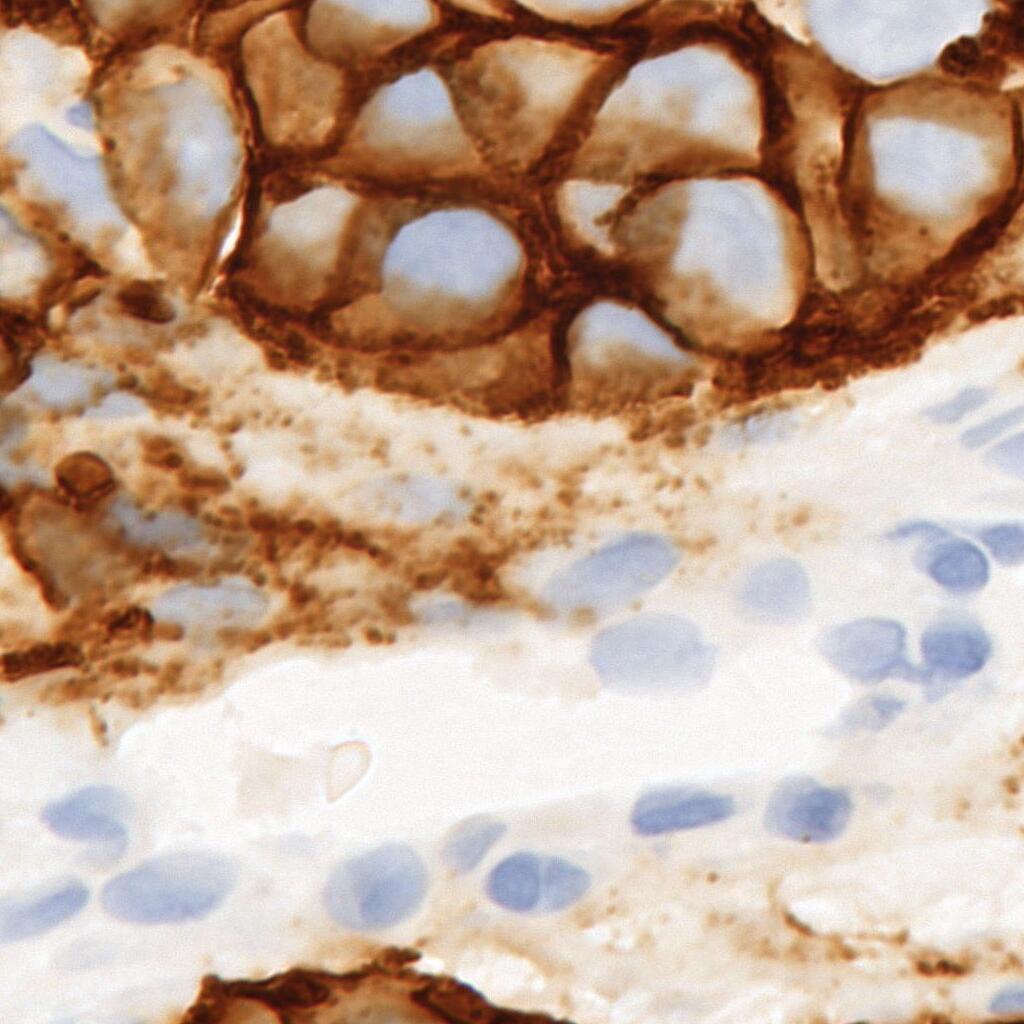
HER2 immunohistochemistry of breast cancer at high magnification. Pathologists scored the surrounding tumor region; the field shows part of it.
HER2 score of the region: 3+
Interpretation: positive